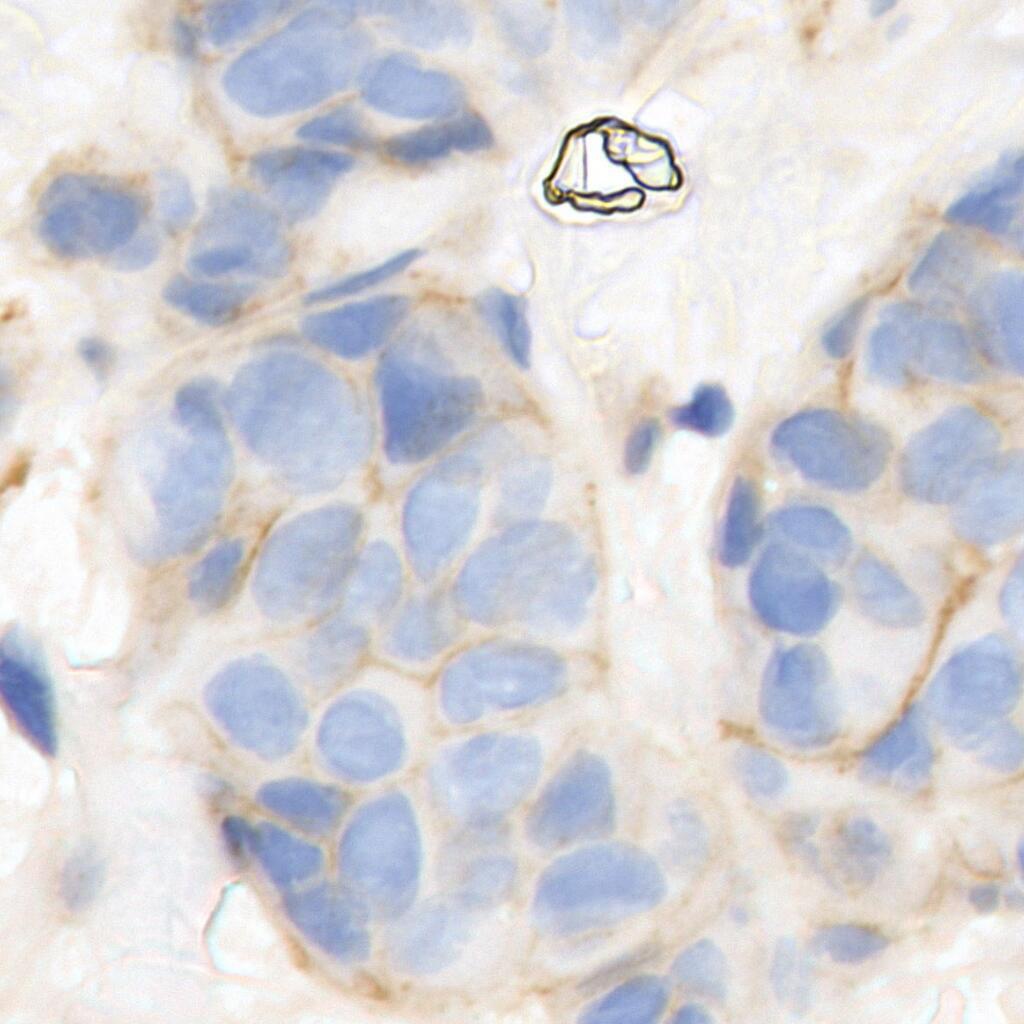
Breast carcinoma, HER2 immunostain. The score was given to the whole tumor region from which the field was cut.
Region's HER2 IHC score: 1+
Interpretation: negative